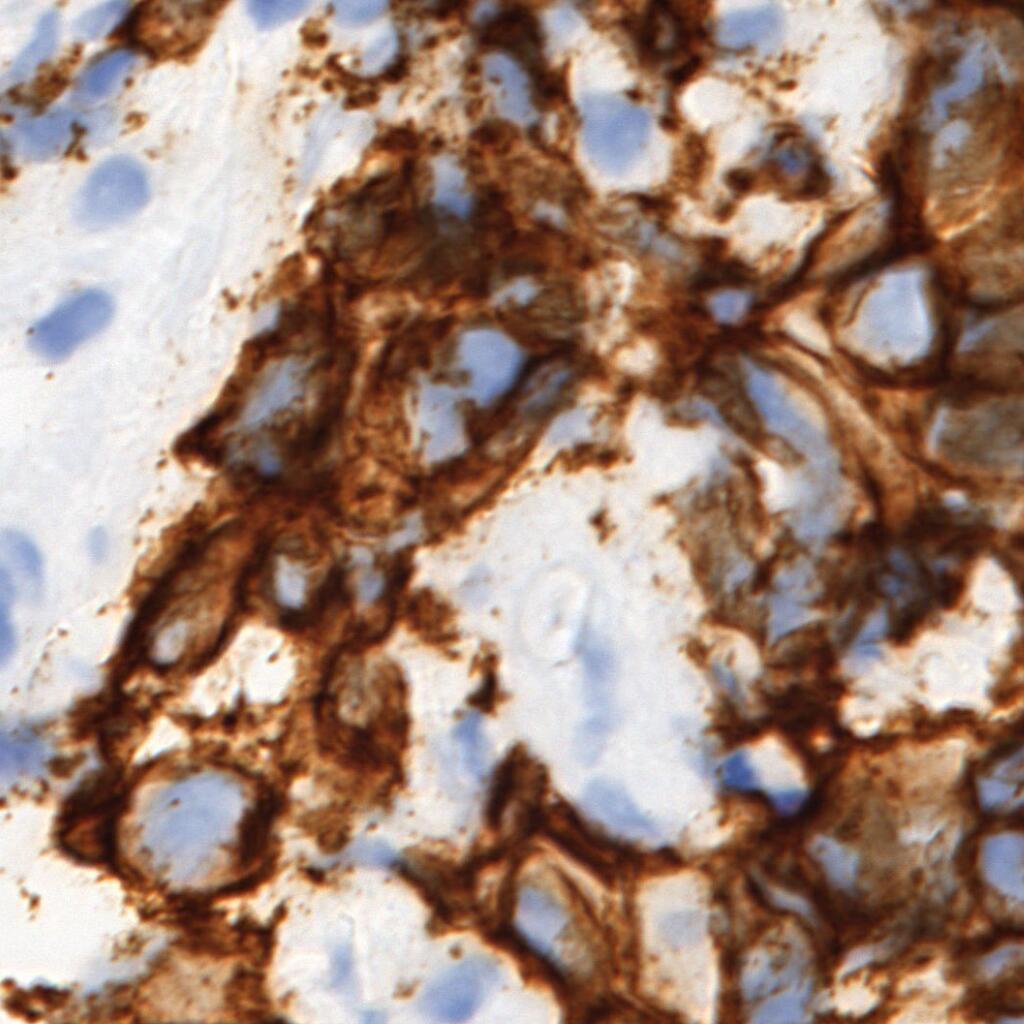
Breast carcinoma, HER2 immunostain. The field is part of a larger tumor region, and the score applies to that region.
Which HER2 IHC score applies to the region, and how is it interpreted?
The region is positive for HER2 by immunohistochemistry (score 3+).